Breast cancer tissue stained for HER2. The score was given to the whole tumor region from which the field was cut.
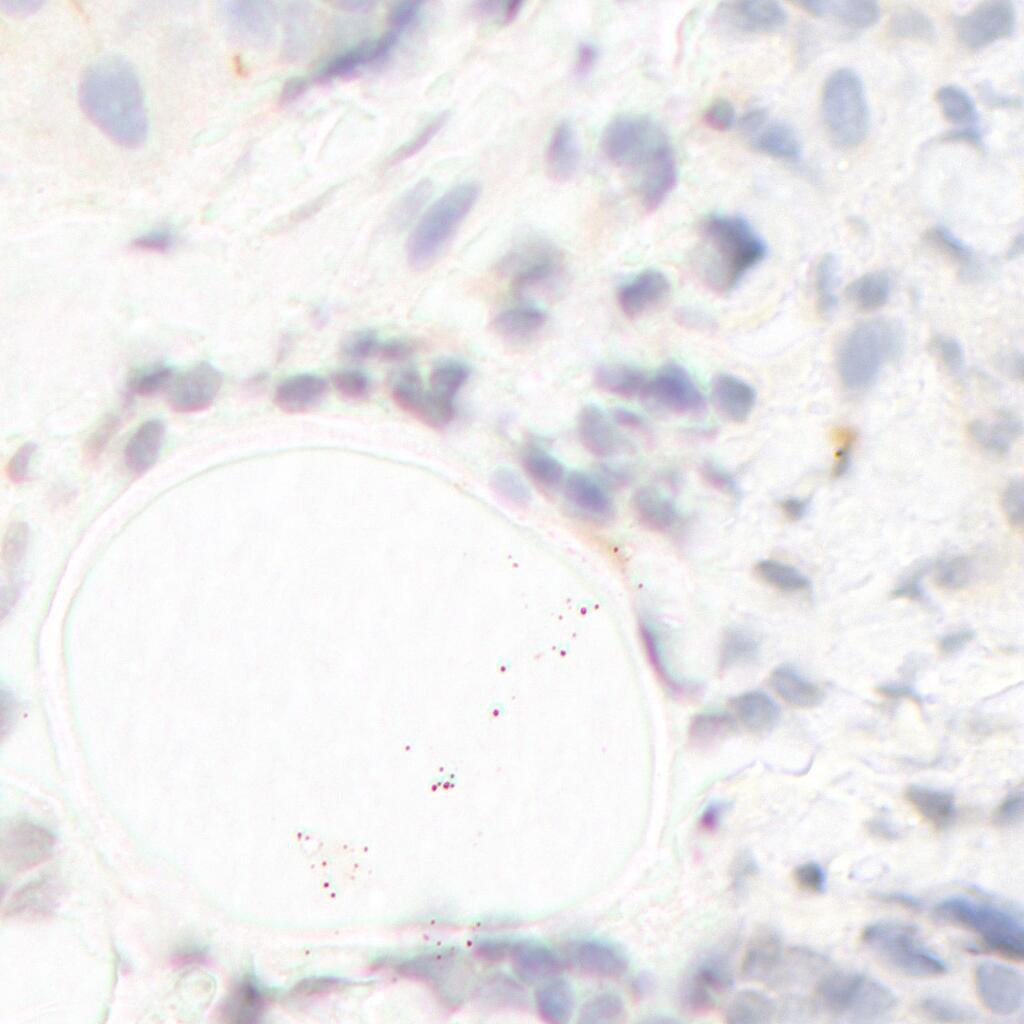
Region's HER2 IHC score: 0
Interpretation: negative